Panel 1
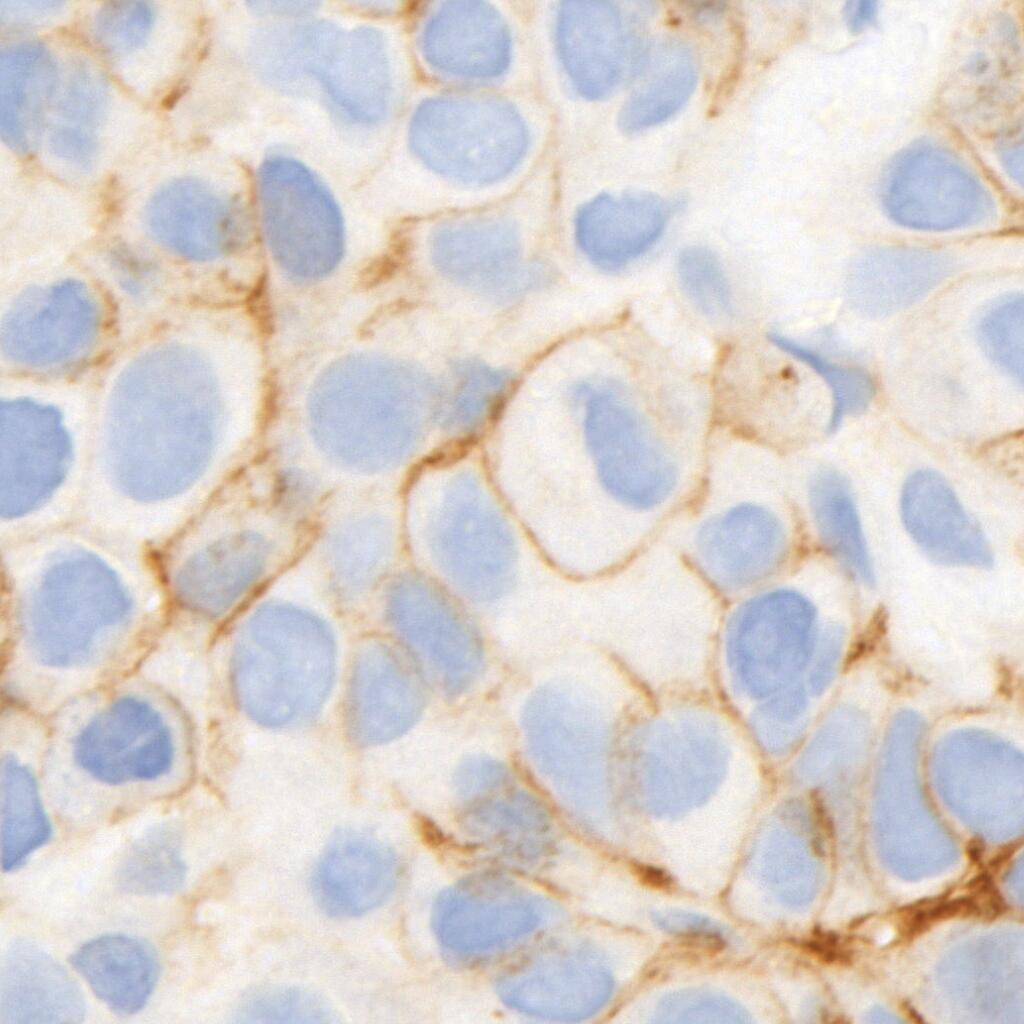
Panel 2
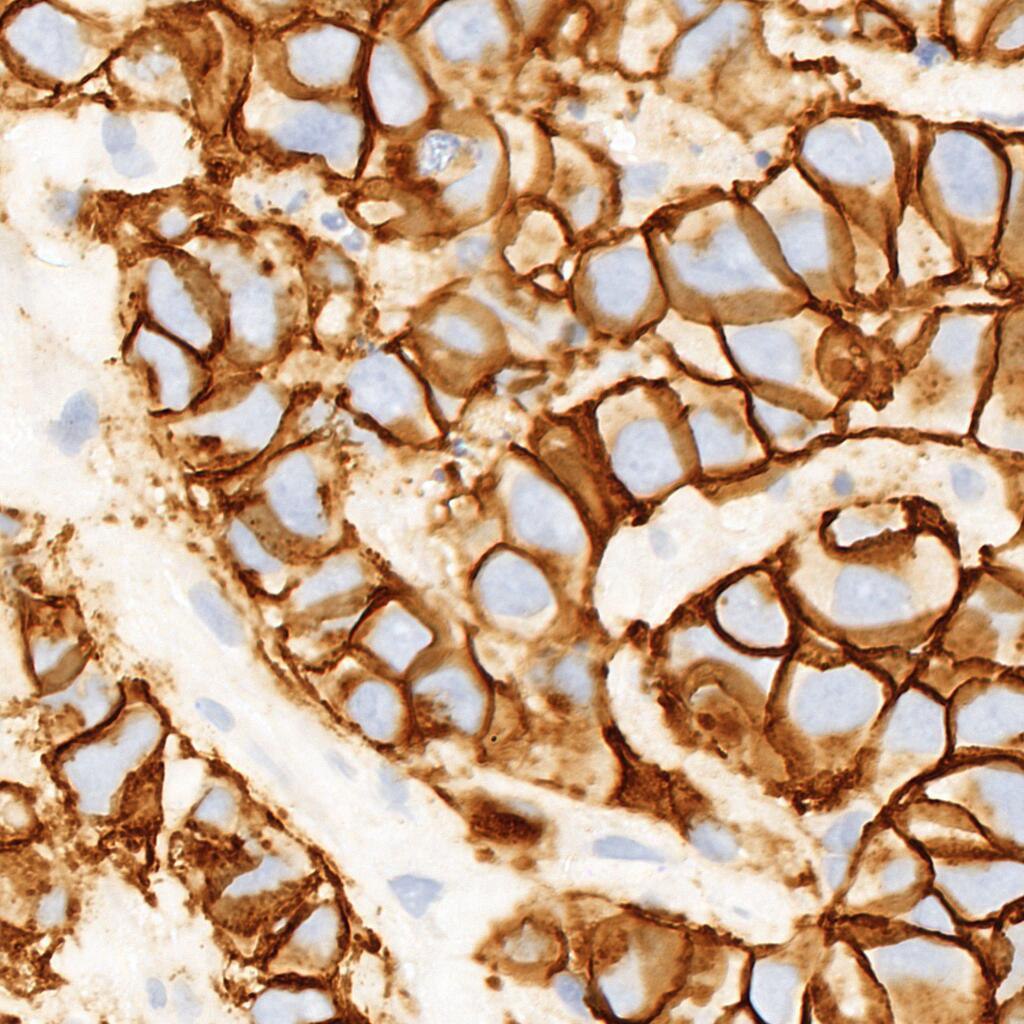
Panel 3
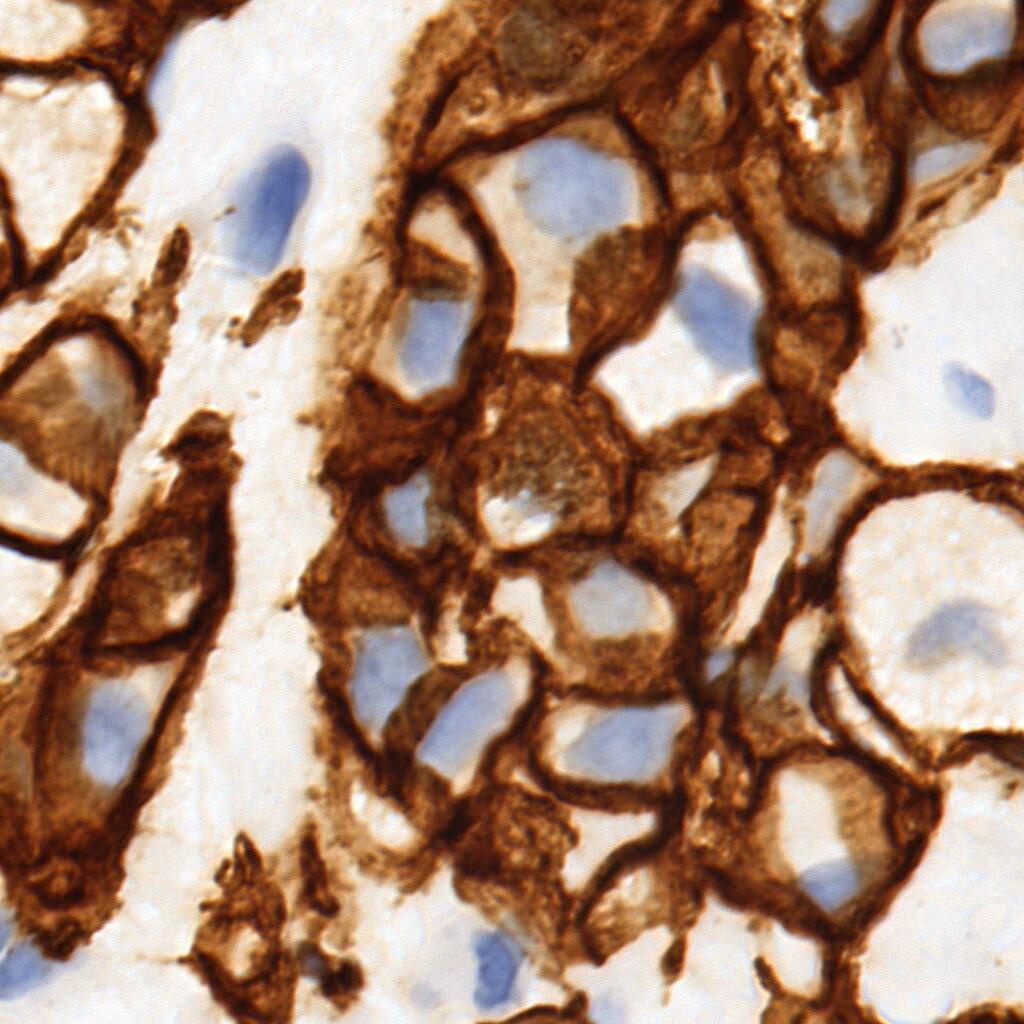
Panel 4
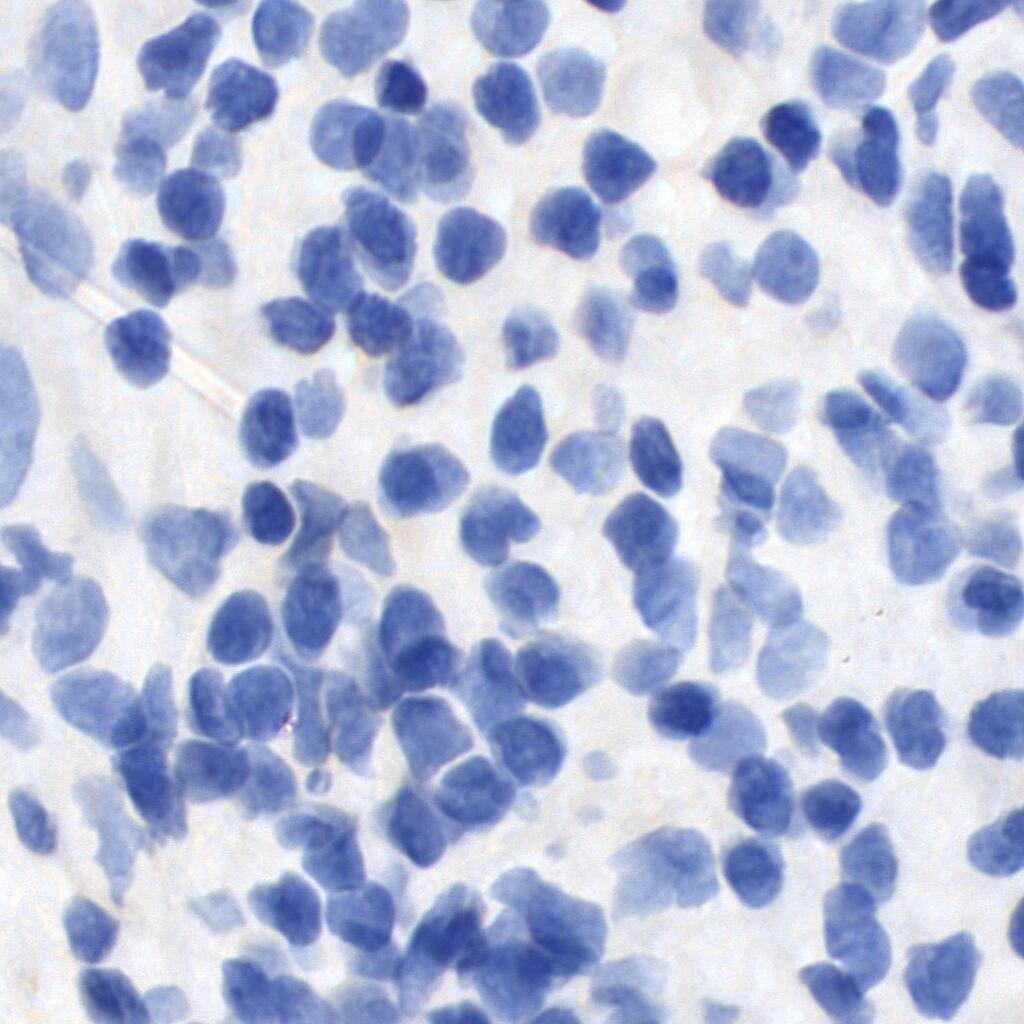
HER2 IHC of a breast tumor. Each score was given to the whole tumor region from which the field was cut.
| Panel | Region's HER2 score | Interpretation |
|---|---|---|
| 1 | 1+ | negative |
| 2 | 3+ | positive |
| 3 | 3+ | positive |
| 4 | 0 | negative |